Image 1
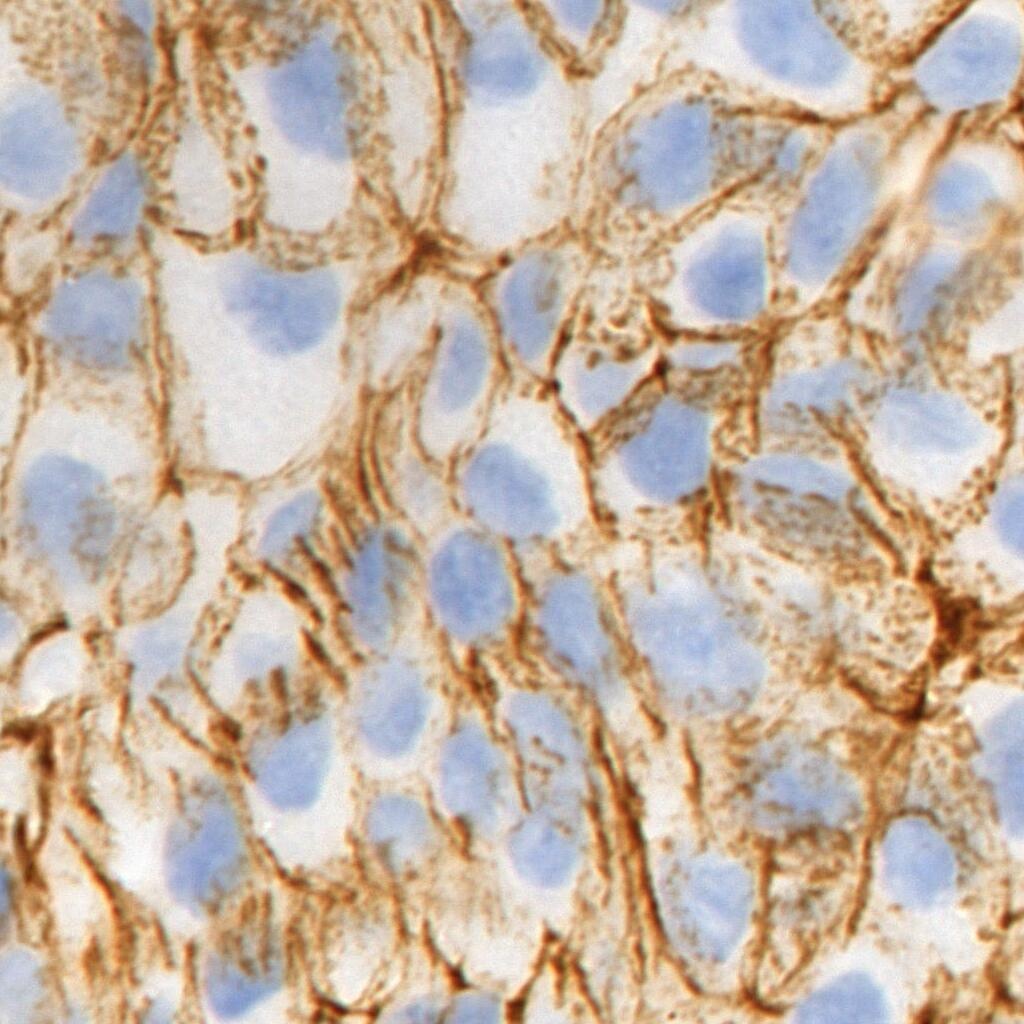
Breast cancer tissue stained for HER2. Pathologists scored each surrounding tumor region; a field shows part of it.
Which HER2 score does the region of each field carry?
HER2 score of the region: 2+ (equivocal). A patient's HER2 score is read over the whole tumor, not one field.
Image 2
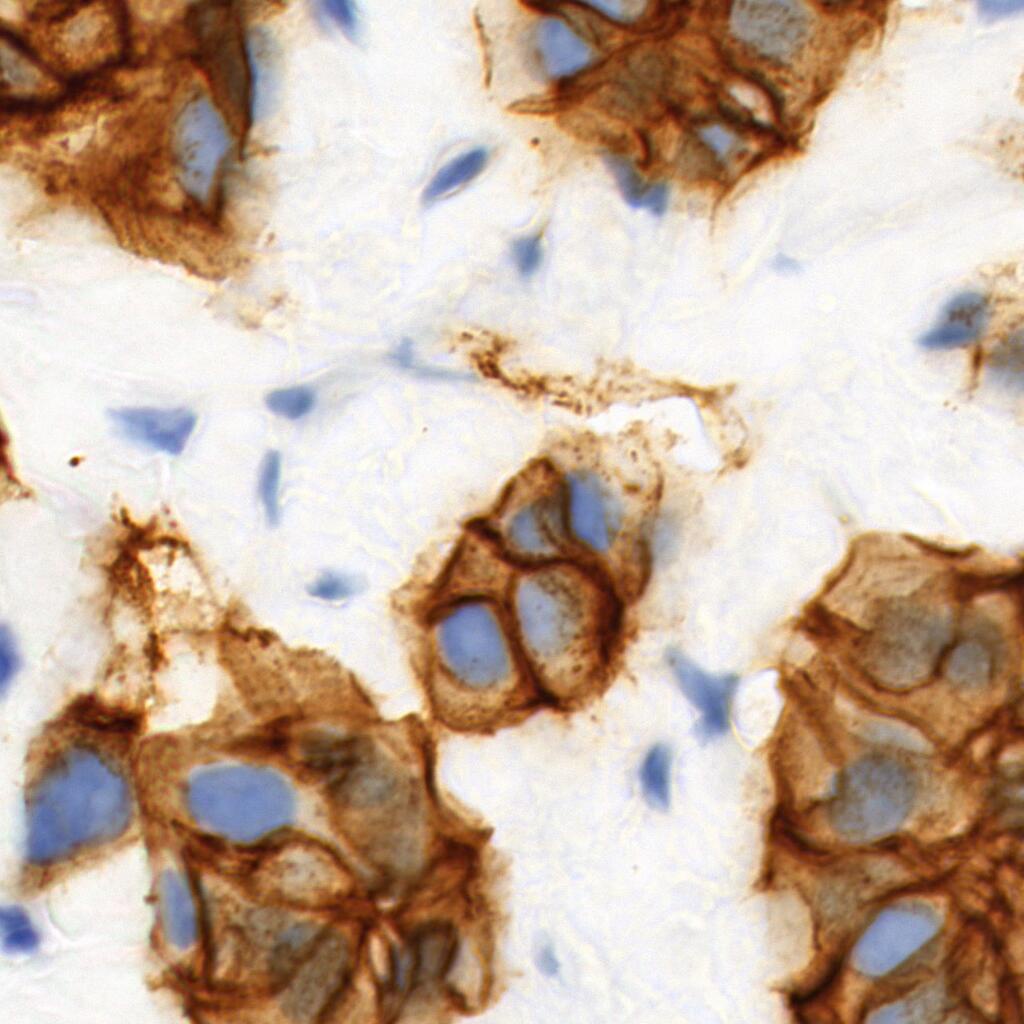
The region is positive for HER2 by immunohistochemistry (score 3+).
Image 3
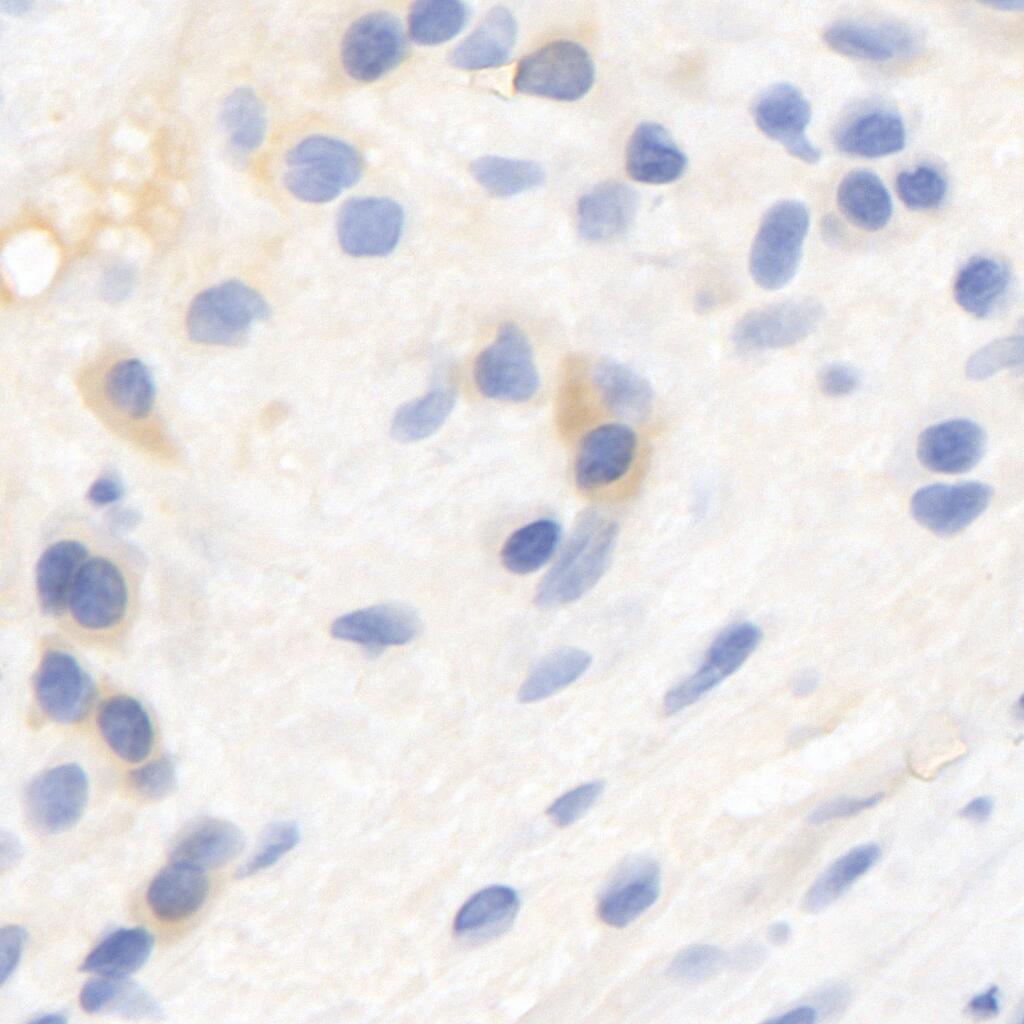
The region scores 0, which is negative.
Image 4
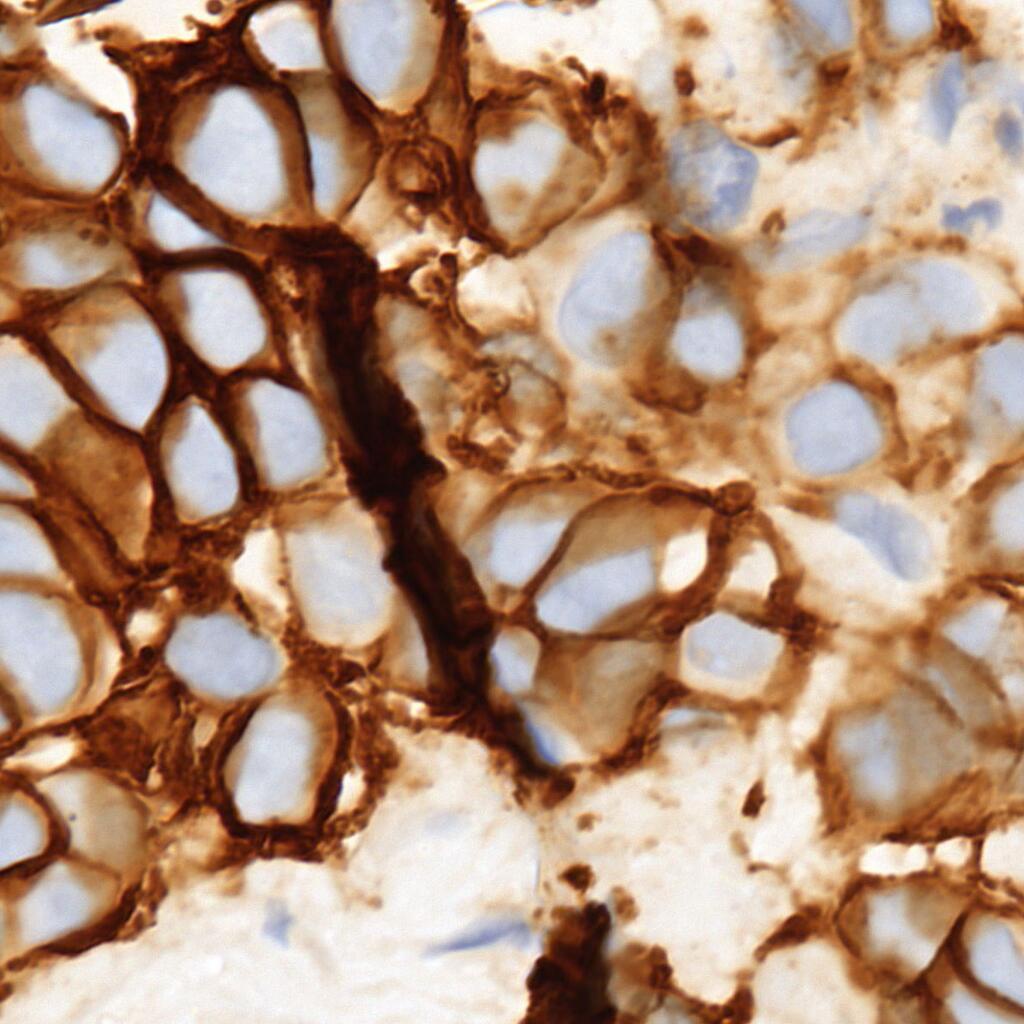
The region scores 3+, a score defined as strong, complete circumferential membrane staining in more than 10% of tumor cells. The result is positive.